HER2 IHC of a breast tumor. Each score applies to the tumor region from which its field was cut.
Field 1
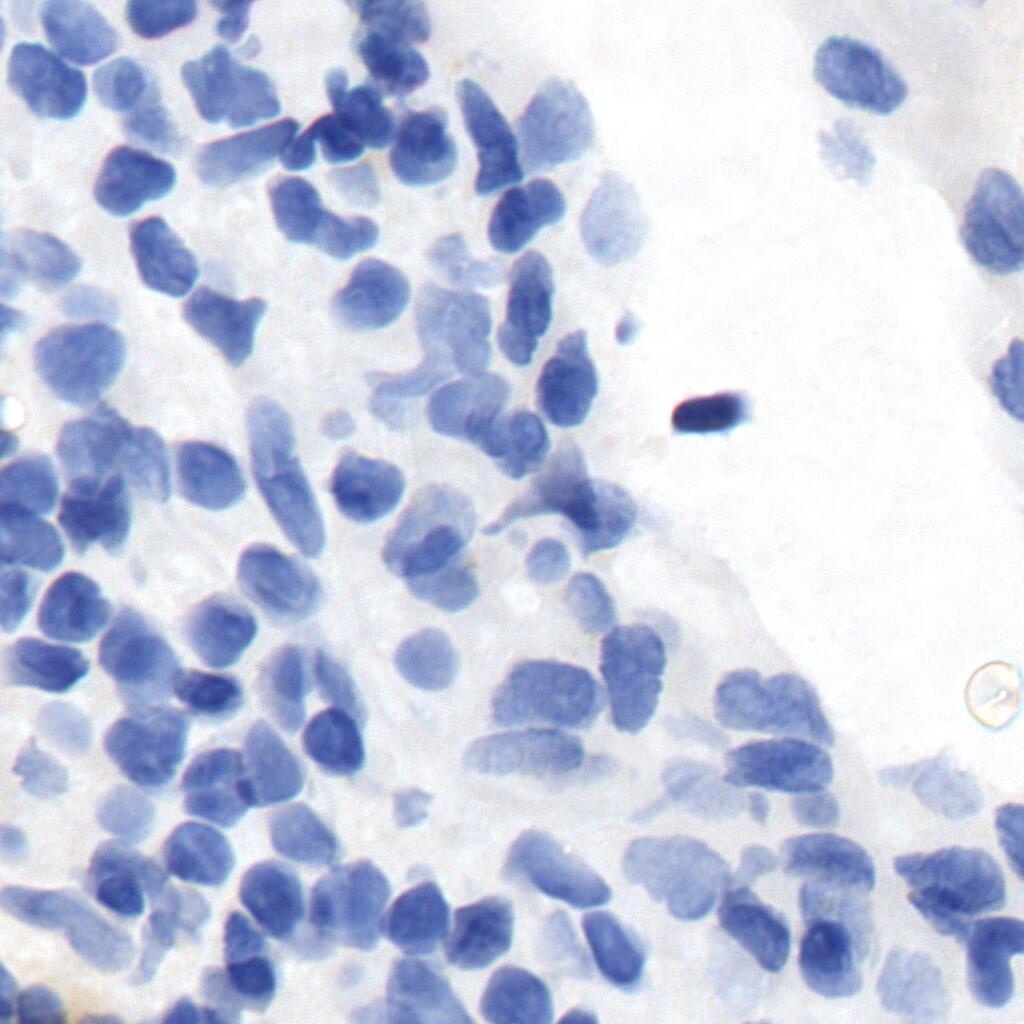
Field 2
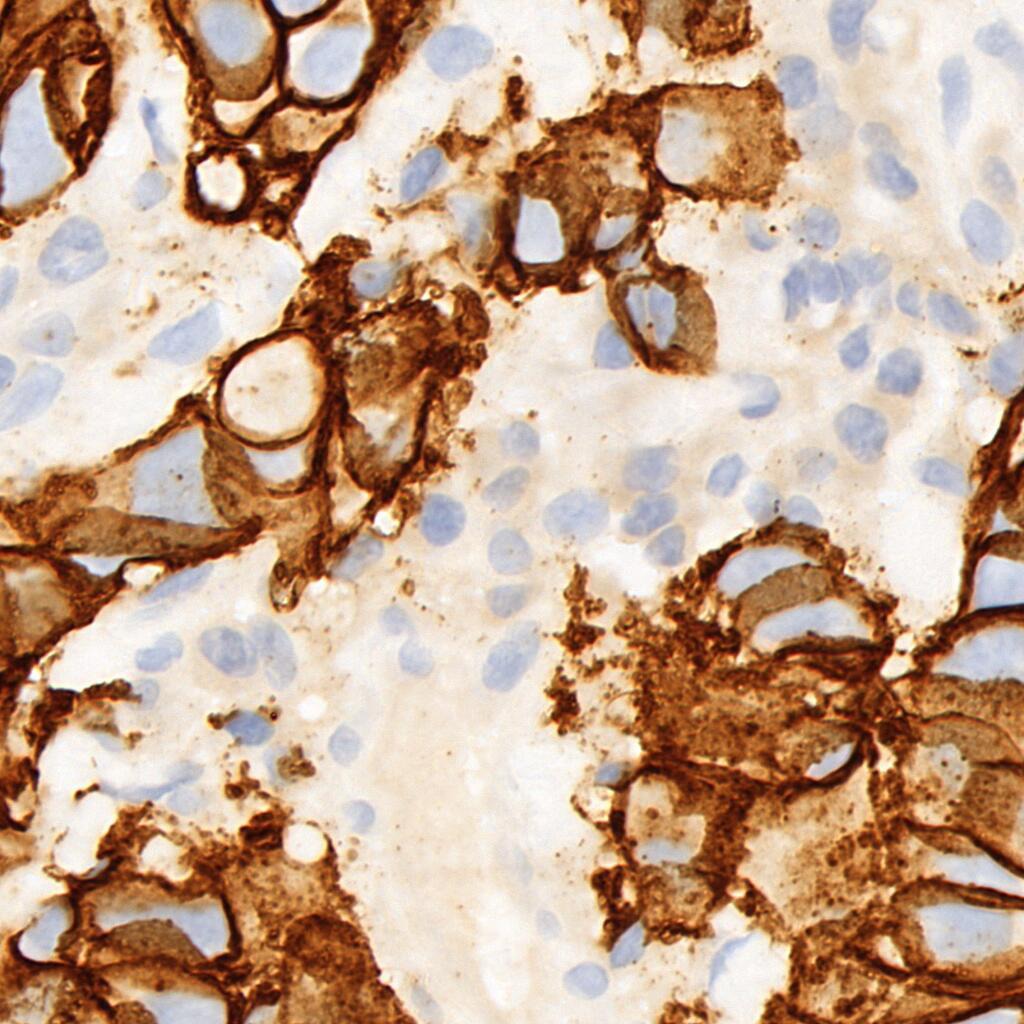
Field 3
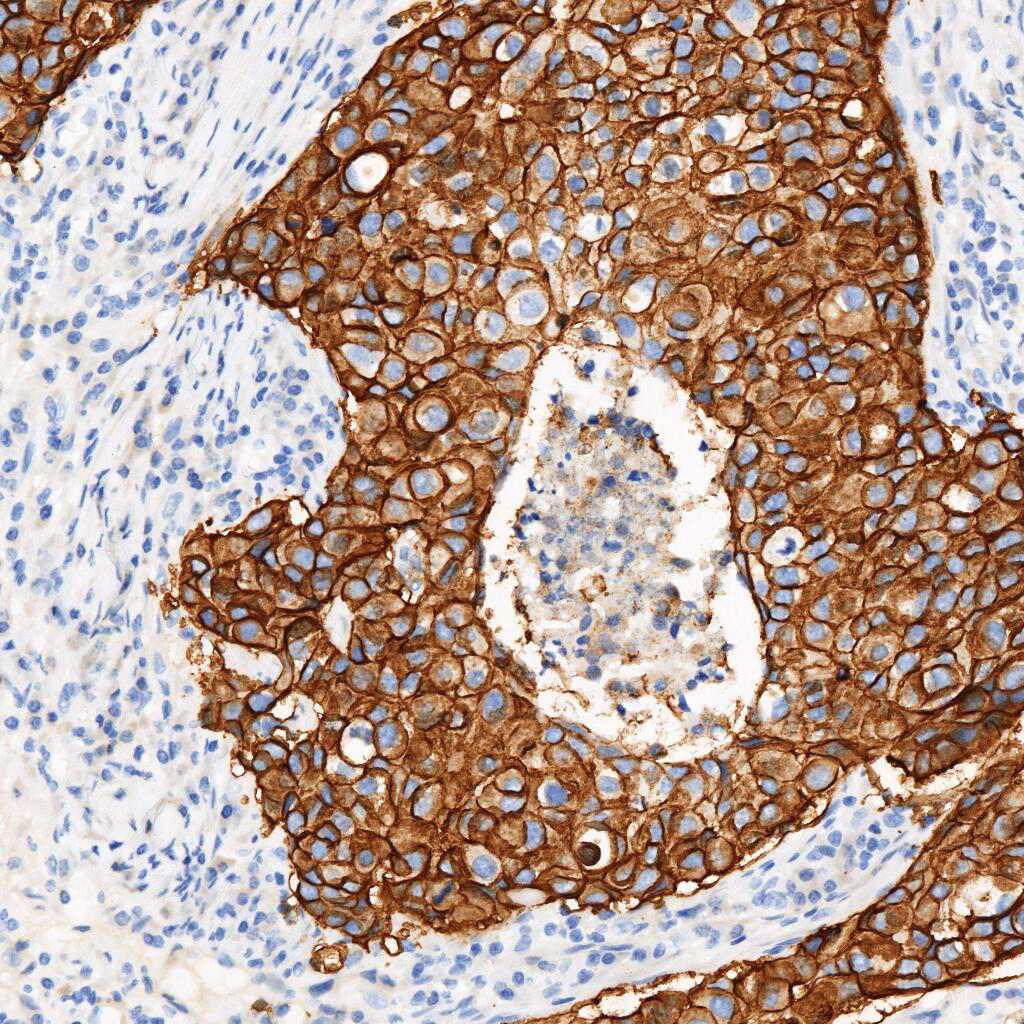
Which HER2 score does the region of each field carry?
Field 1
The region scores 0, which is negative.
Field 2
Region's HER2 IHC score: 3+, positive. This score means strong, complete circumferential membrane staining in more than 10% of tumor cells.
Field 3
IHC score of the tumor region: 3+, positive. This score means strong, complete circumferential membrane staining in more than 10% of tumor cells.